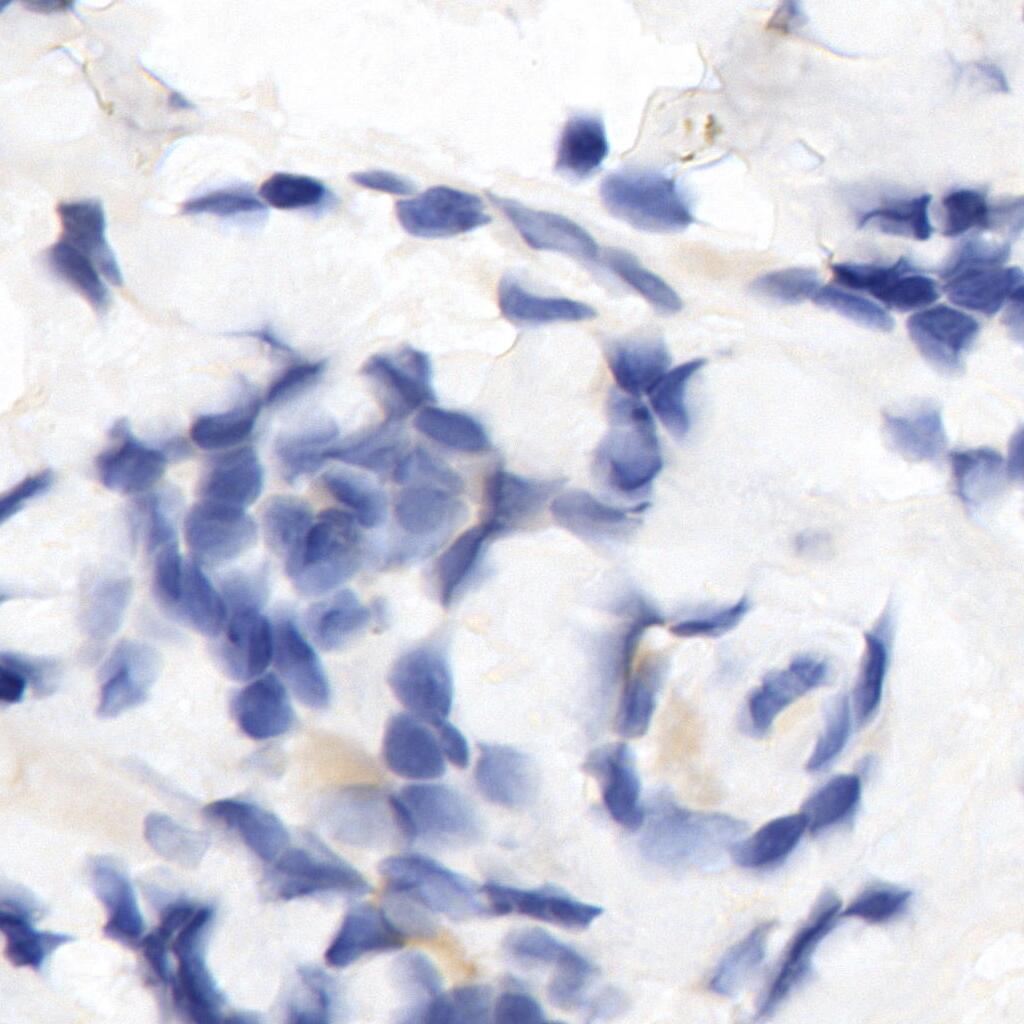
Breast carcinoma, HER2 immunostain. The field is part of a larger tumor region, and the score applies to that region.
IHC score of the tumor region: 0
Interpretation: negative